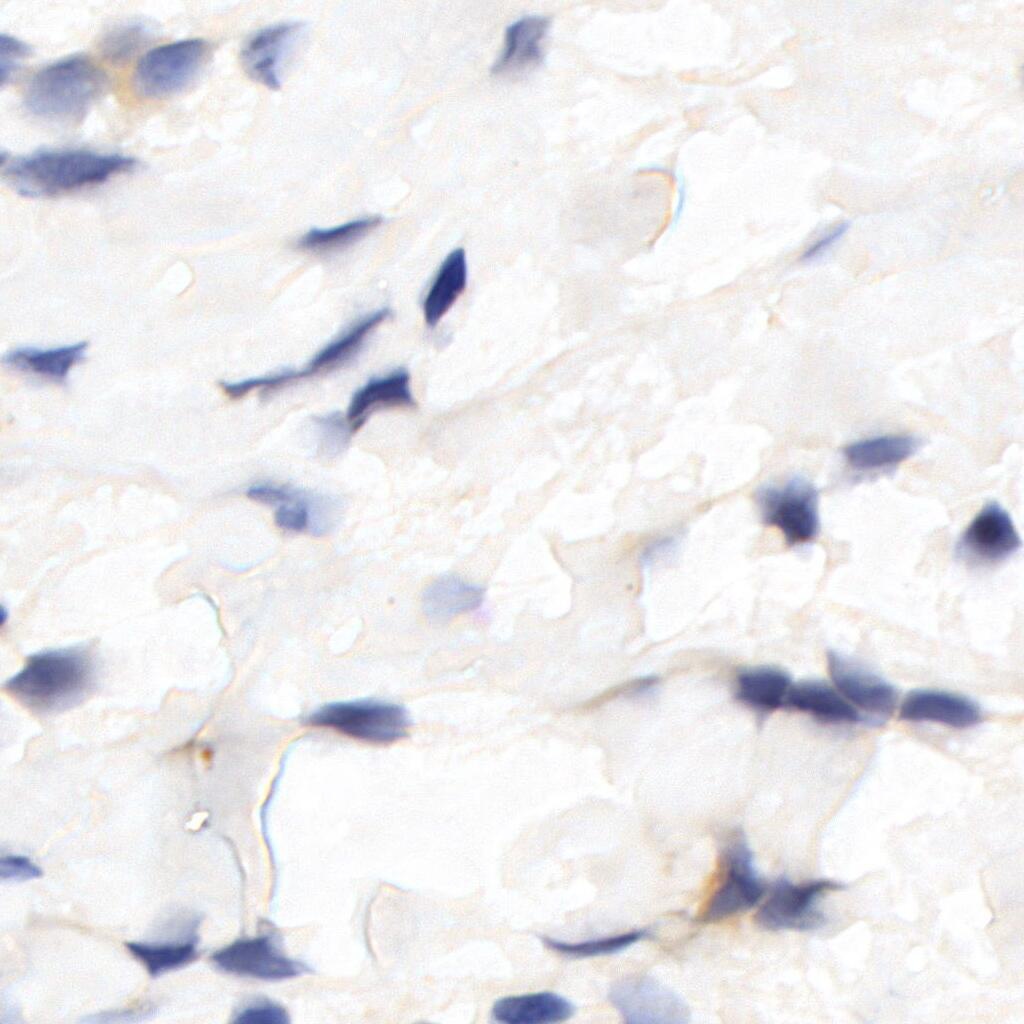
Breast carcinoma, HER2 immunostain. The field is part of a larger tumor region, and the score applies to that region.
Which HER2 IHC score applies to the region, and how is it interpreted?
IHC score of the tumor region: 0, negative.